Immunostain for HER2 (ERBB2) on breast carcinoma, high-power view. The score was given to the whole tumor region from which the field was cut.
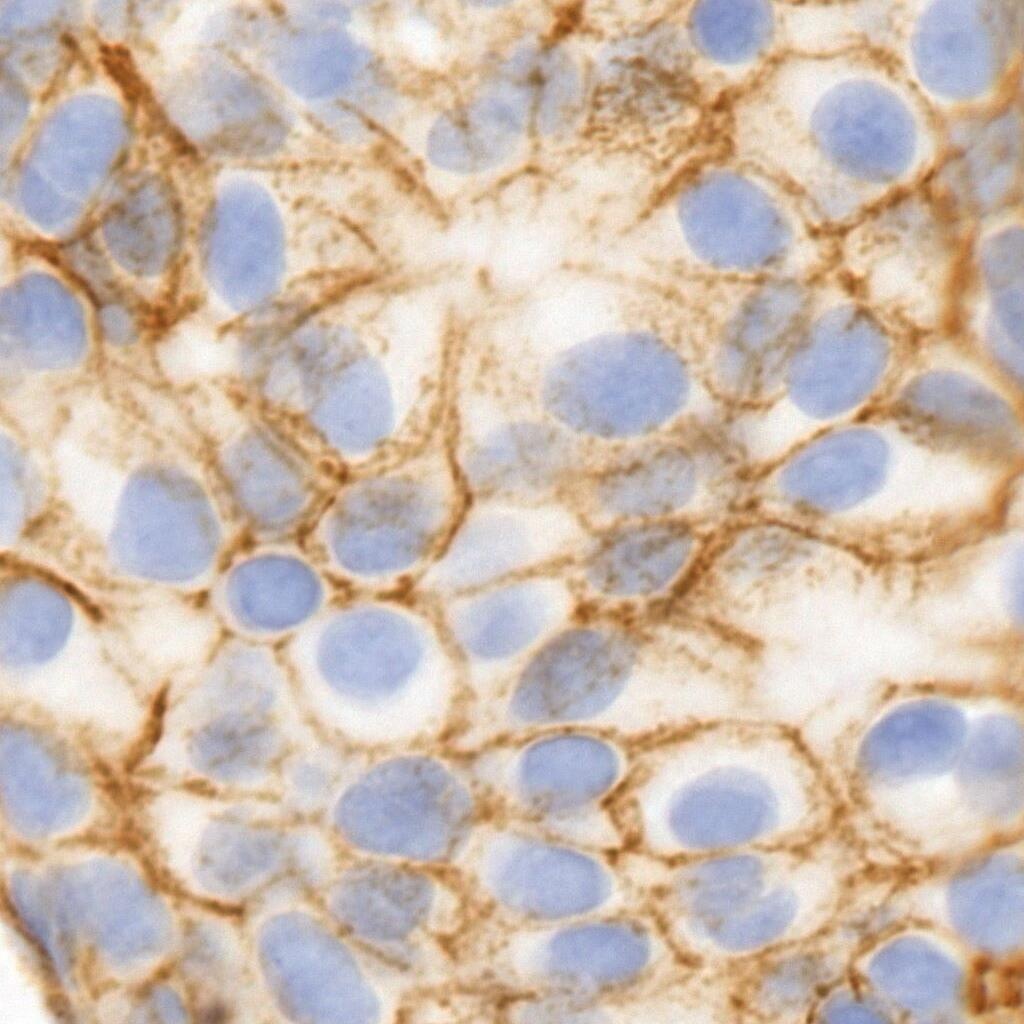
IHC score of the tumor region: 2+
Interpretation: equivocal